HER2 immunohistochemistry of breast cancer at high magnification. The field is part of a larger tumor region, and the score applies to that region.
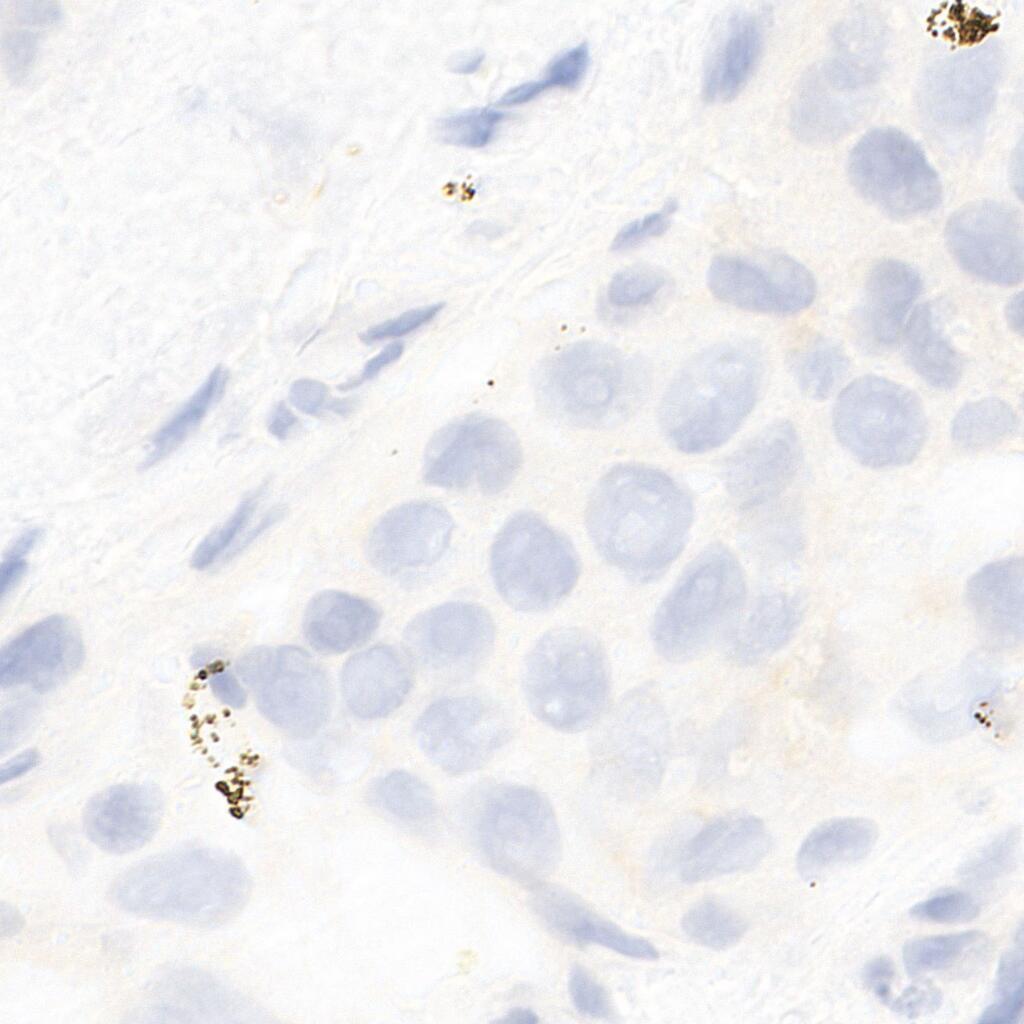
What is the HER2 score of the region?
HER2 score of the region: 0, negative.